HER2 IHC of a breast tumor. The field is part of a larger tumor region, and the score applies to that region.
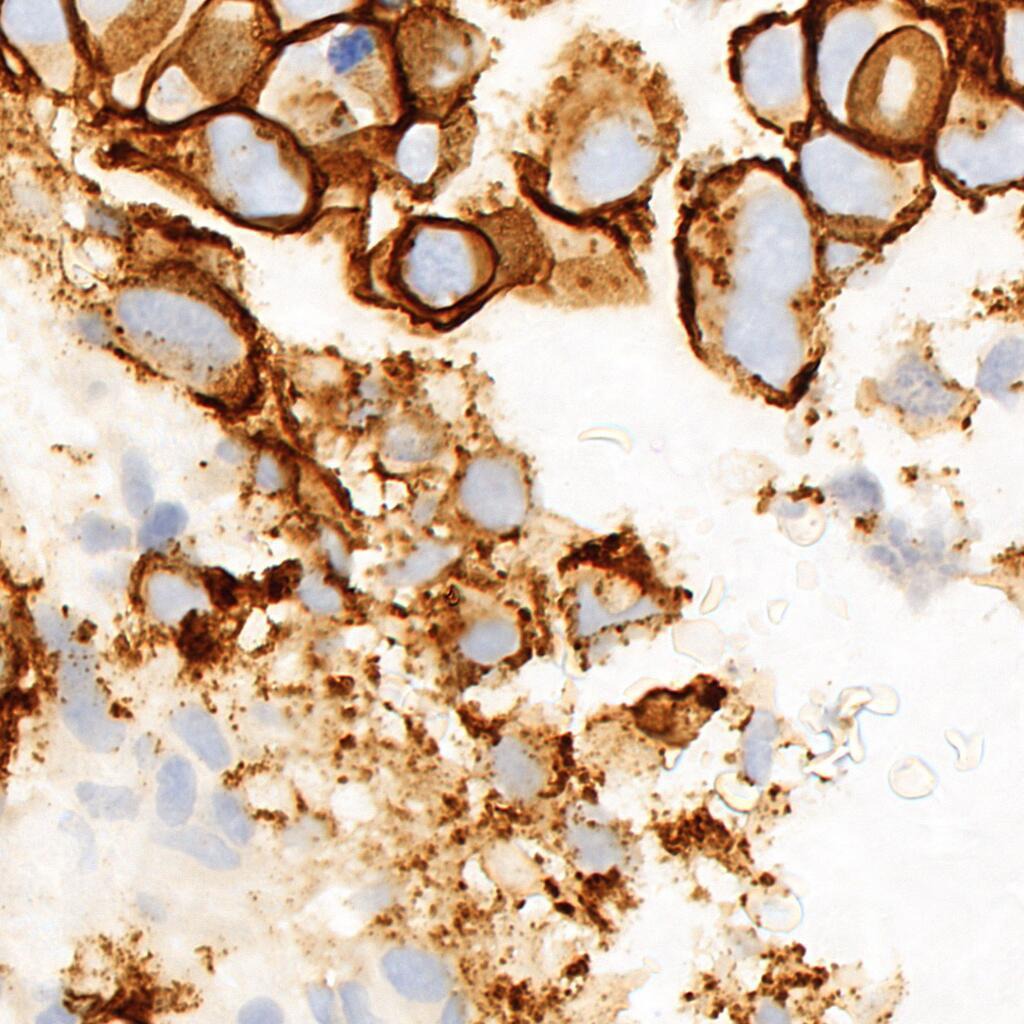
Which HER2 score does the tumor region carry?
Region's HER2 IHC score: 3+, positive. This score means intense, complete circumferential membrane staining in over 10% of tumor cells.